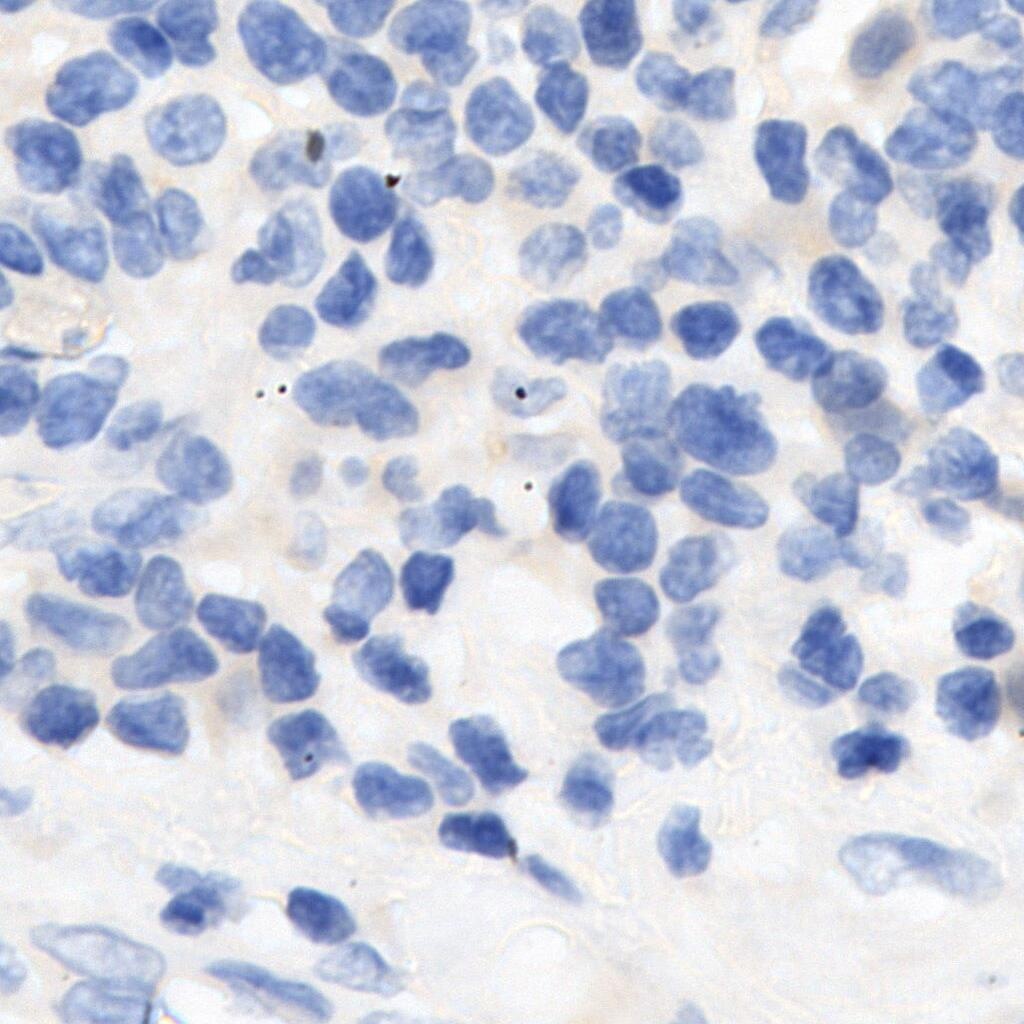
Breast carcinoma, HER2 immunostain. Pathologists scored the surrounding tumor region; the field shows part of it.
IHC score of the tumor region: 0
Interpretation: negative